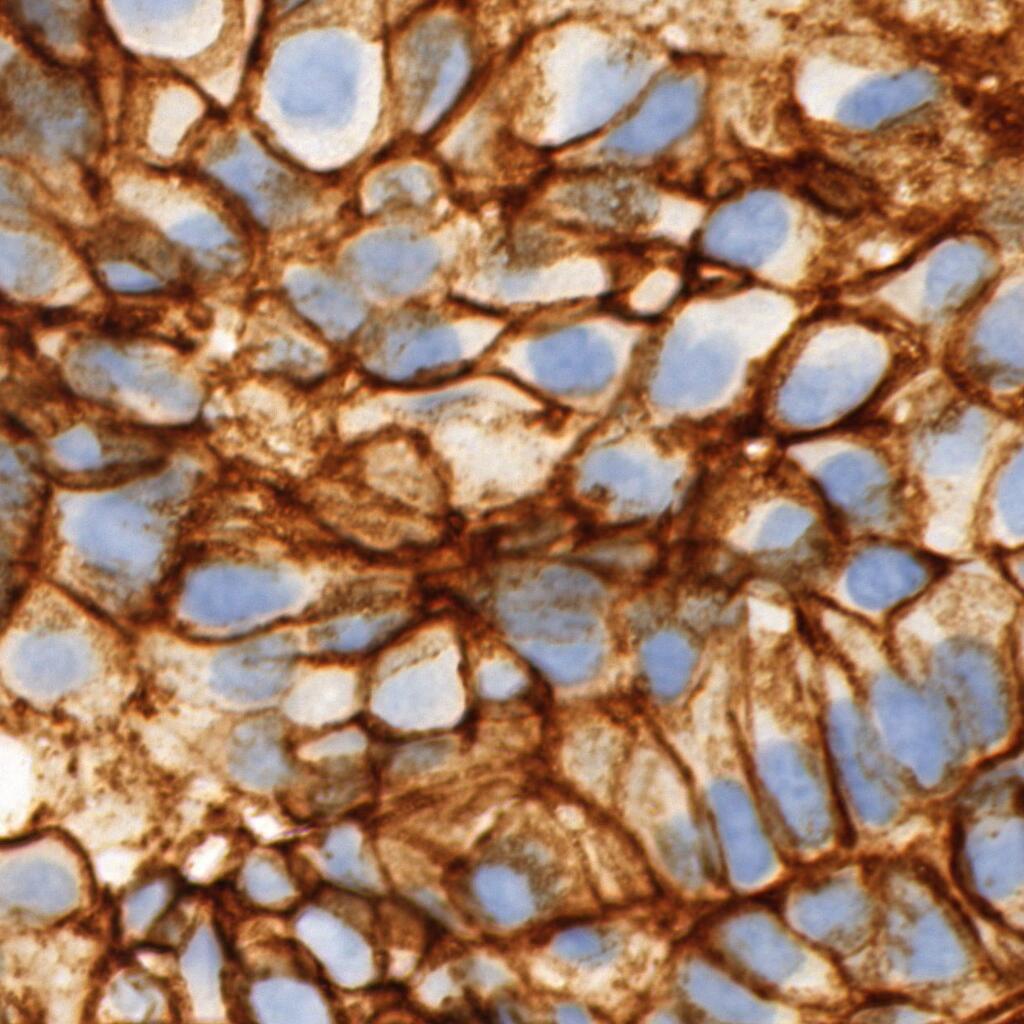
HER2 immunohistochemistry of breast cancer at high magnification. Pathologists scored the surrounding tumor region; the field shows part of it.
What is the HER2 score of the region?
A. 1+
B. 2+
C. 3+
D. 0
C. 3+